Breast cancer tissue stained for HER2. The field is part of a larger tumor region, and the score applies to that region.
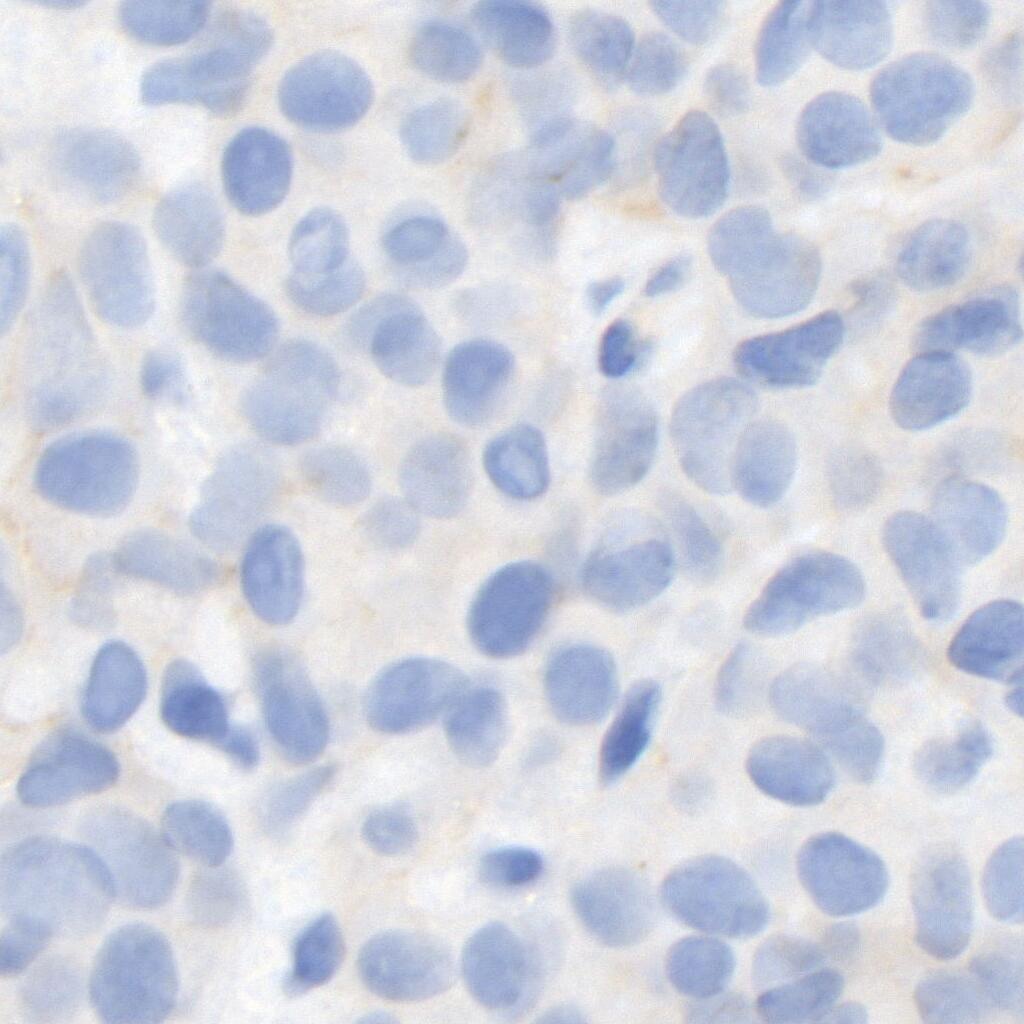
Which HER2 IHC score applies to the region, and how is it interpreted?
Region's HER2 IHC score: 0, negative. One field does not decide a patient's score, which is read over all tumor cells in the specimen.